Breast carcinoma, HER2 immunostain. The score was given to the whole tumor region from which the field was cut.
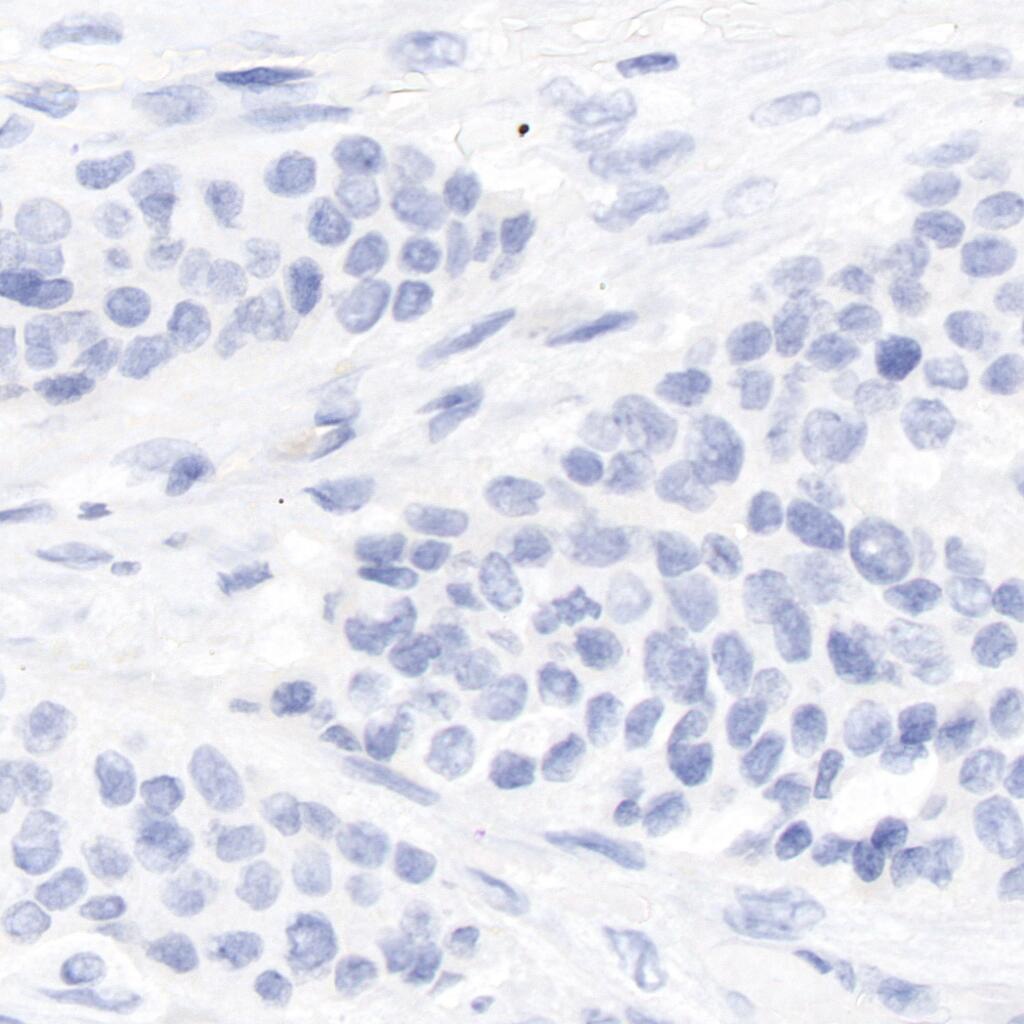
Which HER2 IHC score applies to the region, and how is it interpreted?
HER2 score of the region: 0, negative.